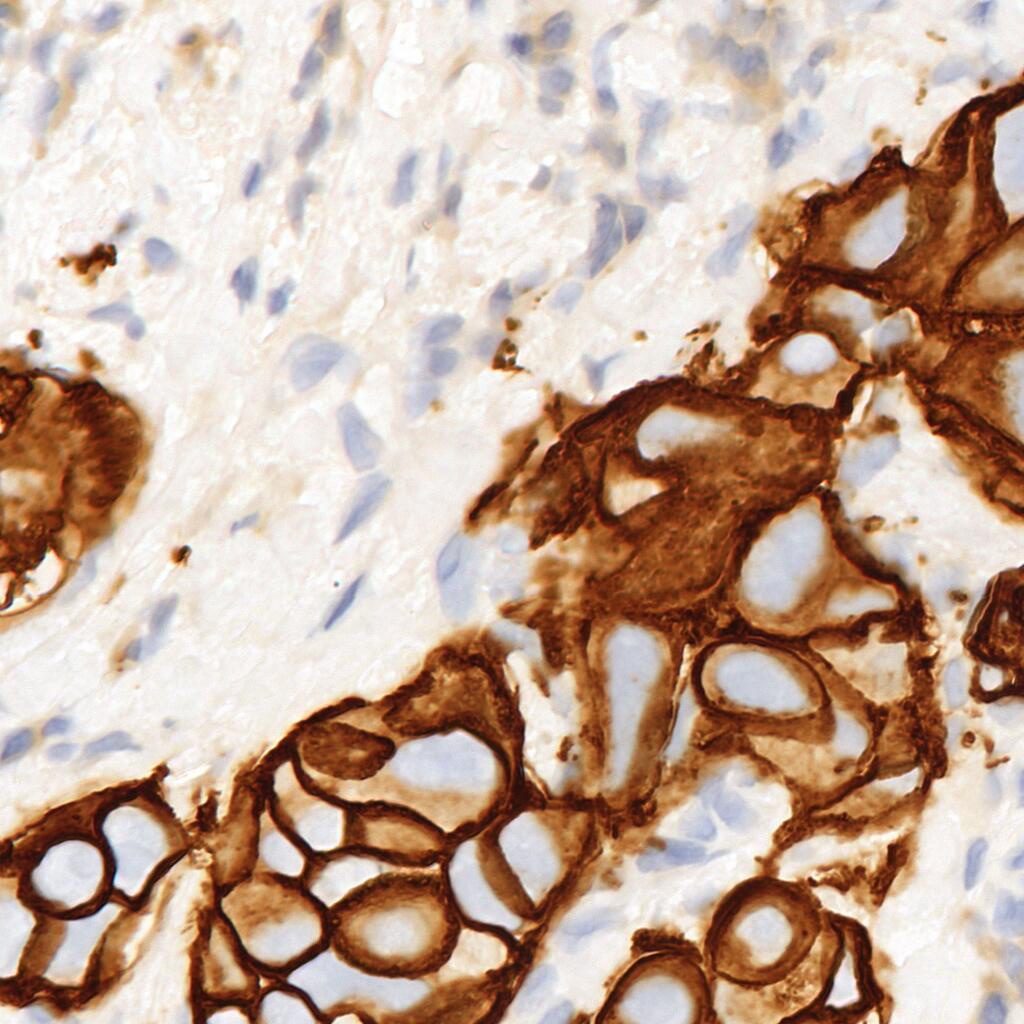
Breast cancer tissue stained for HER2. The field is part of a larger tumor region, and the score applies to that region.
The region scores 3+, a score defined as intense, complete circumferential membrane staining in over 10% of tumor cells. The result is positive.